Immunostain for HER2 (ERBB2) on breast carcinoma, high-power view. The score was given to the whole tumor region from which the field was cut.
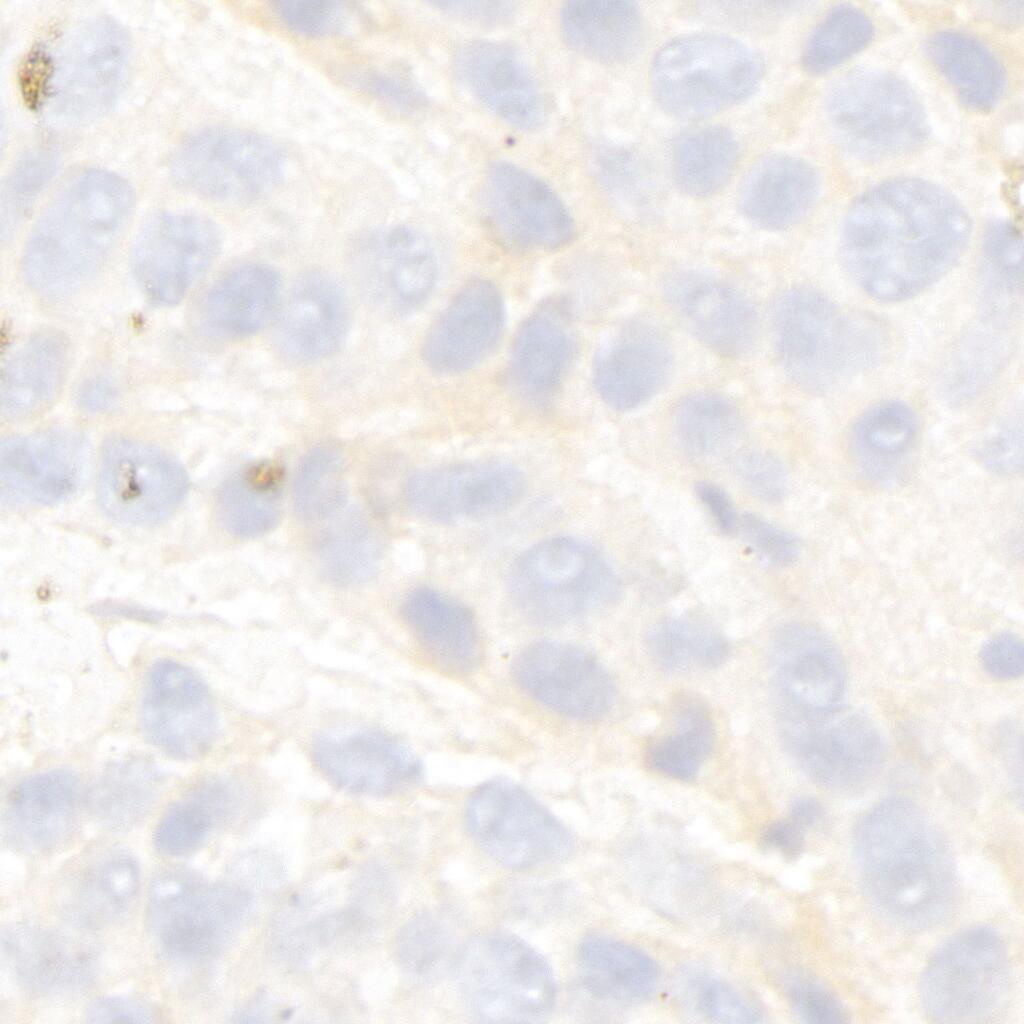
IHC score of the tumor region: 0, negative.